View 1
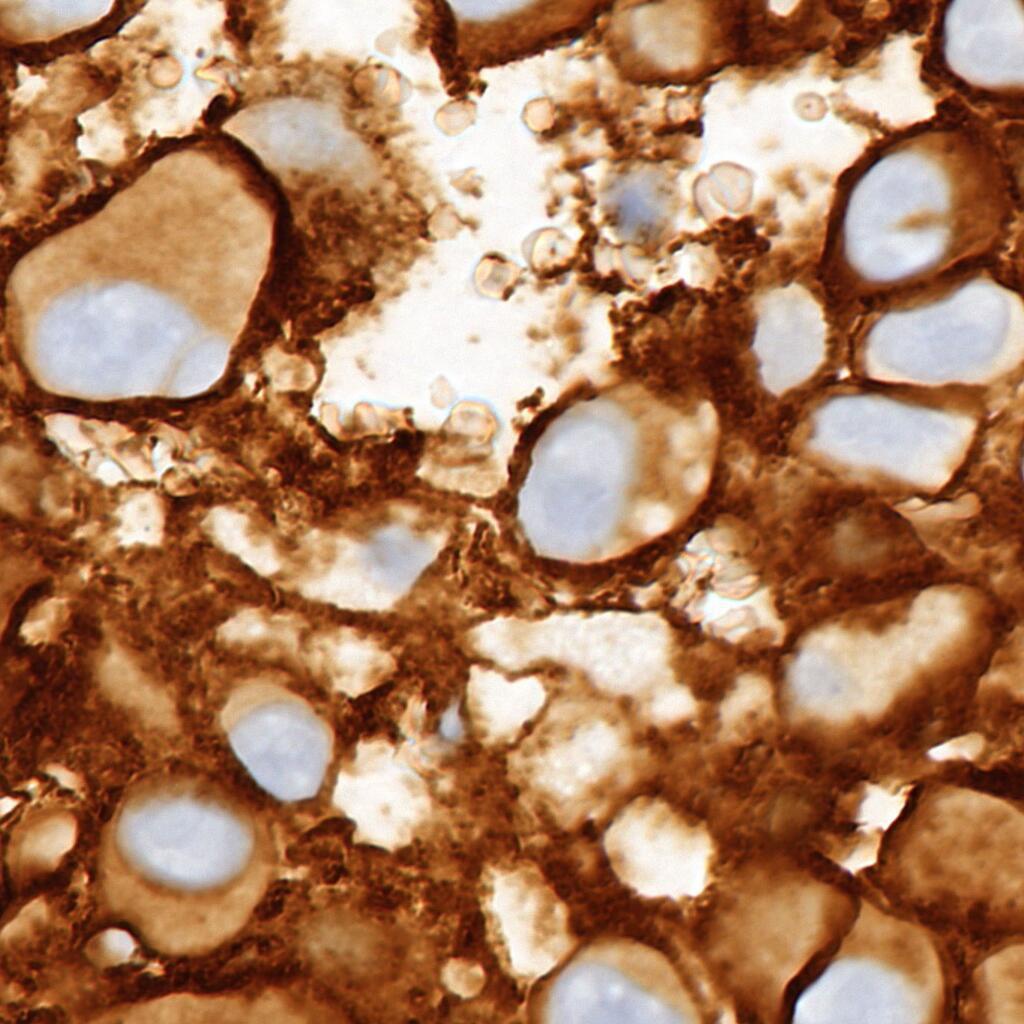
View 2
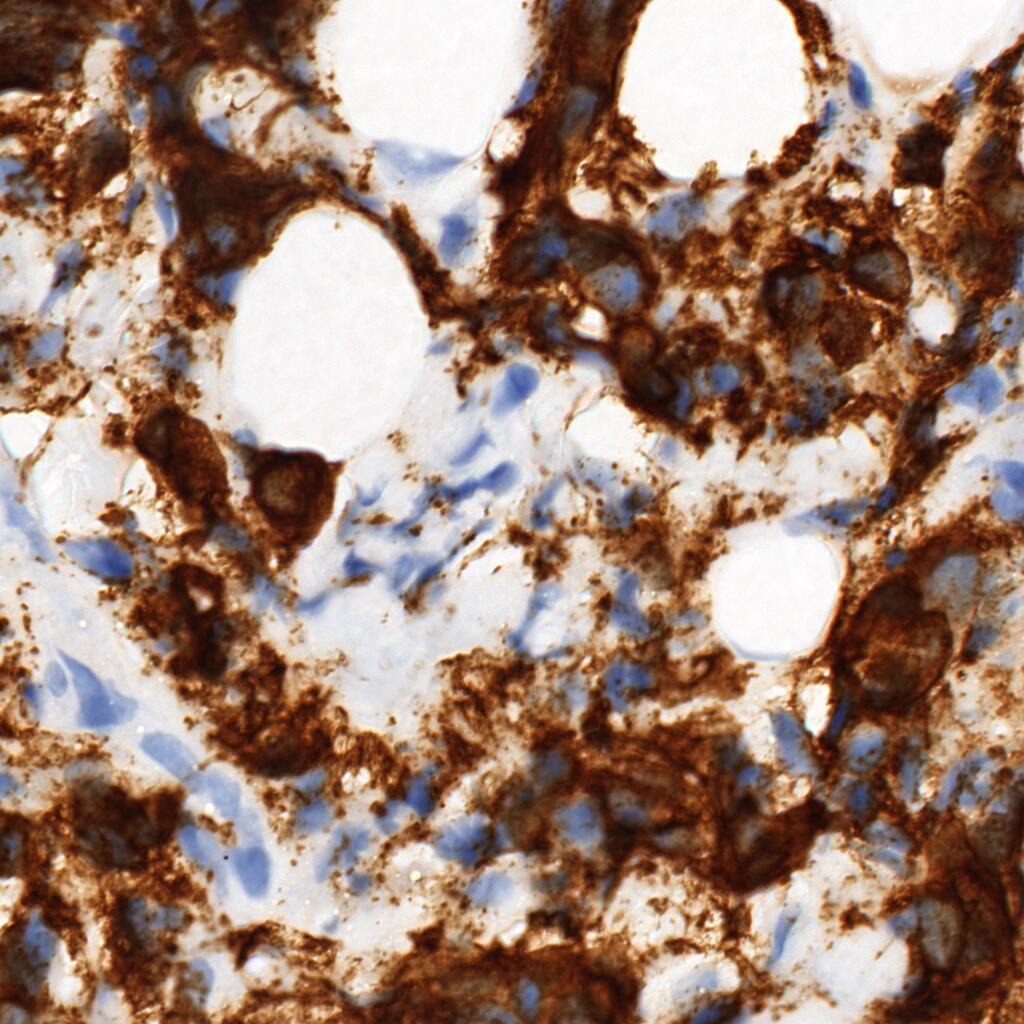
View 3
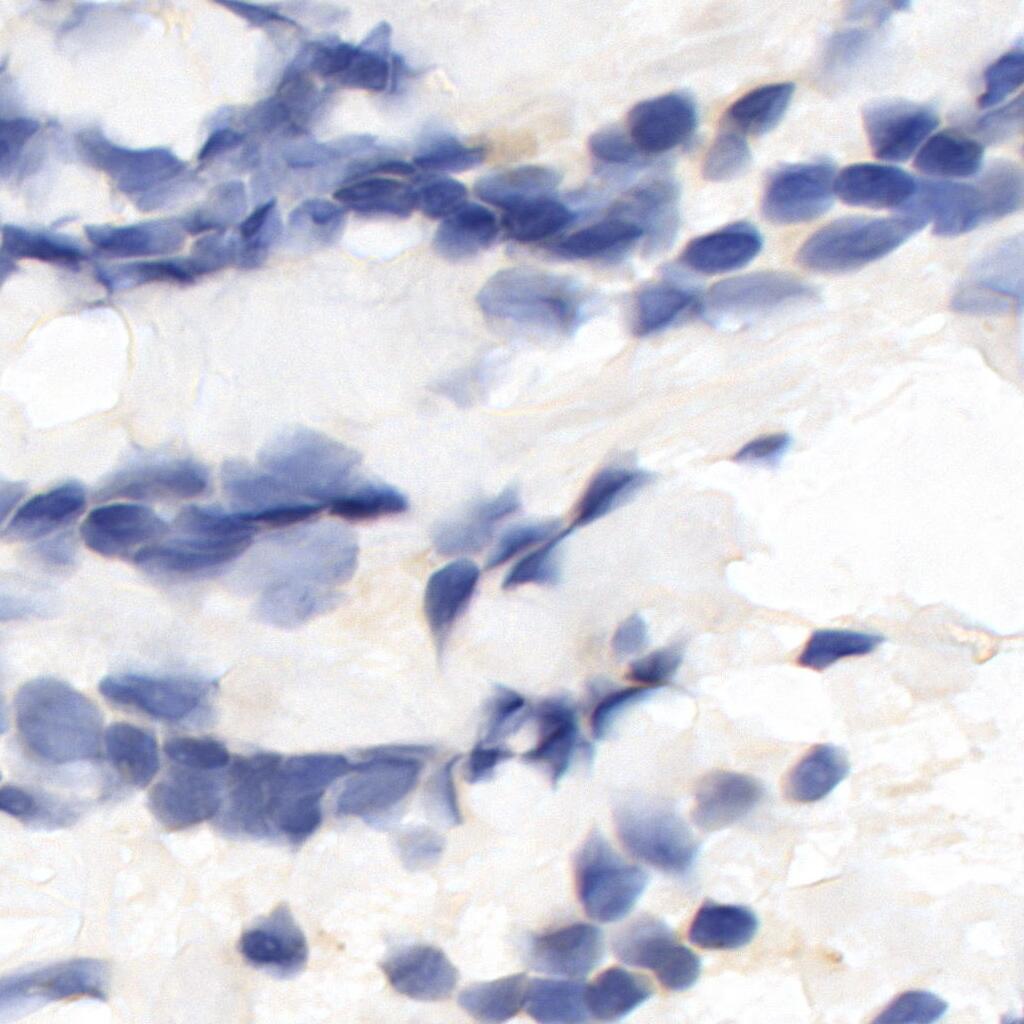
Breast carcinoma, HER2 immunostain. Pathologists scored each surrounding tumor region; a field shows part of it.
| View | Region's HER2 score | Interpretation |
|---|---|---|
| 1 | 3+ | positive |
| 2 | 3+ | positive |
| 3 | 0 | negative |